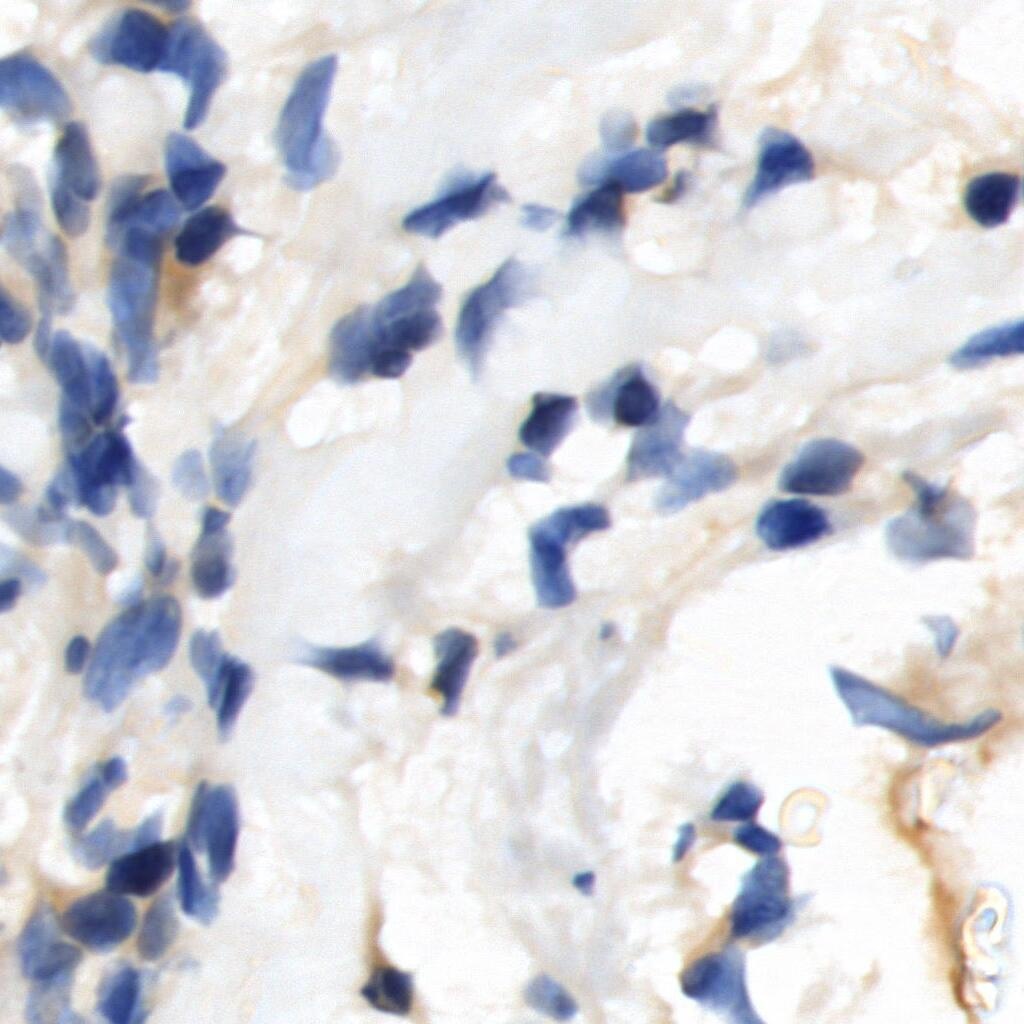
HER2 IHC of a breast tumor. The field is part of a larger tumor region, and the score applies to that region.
Region's HER2 IHC score: 0
Interpretation: negative